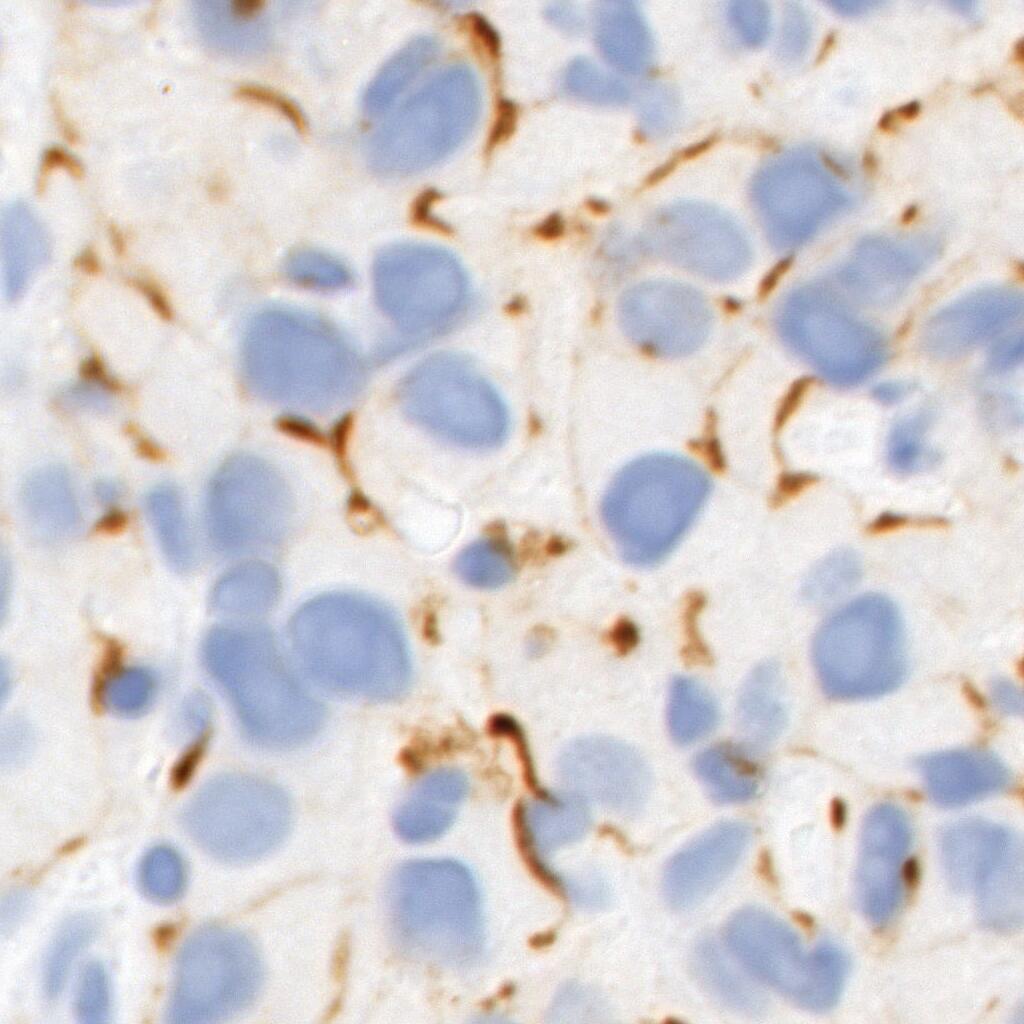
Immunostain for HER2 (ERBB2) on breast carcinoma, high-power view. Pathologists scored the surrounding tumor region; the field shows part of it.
HER2 score of the region: 1+ (negative).